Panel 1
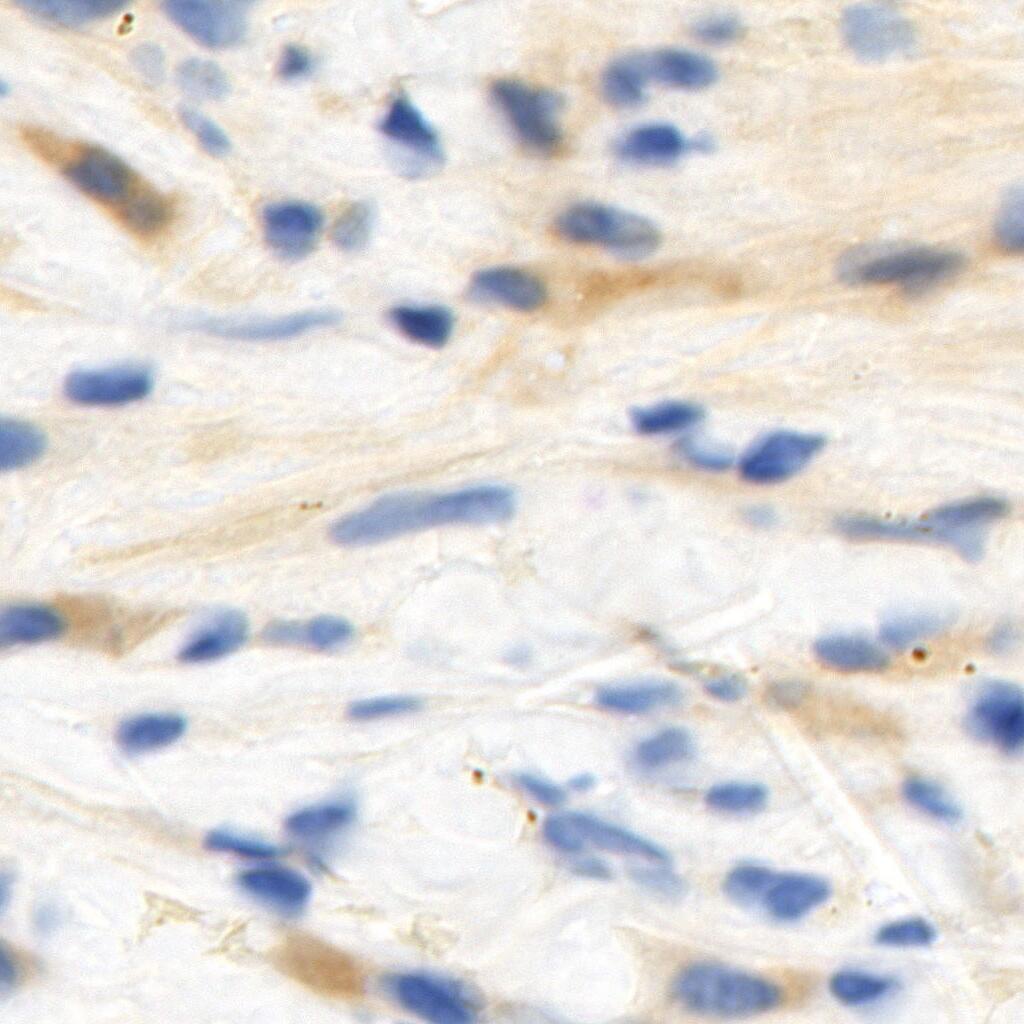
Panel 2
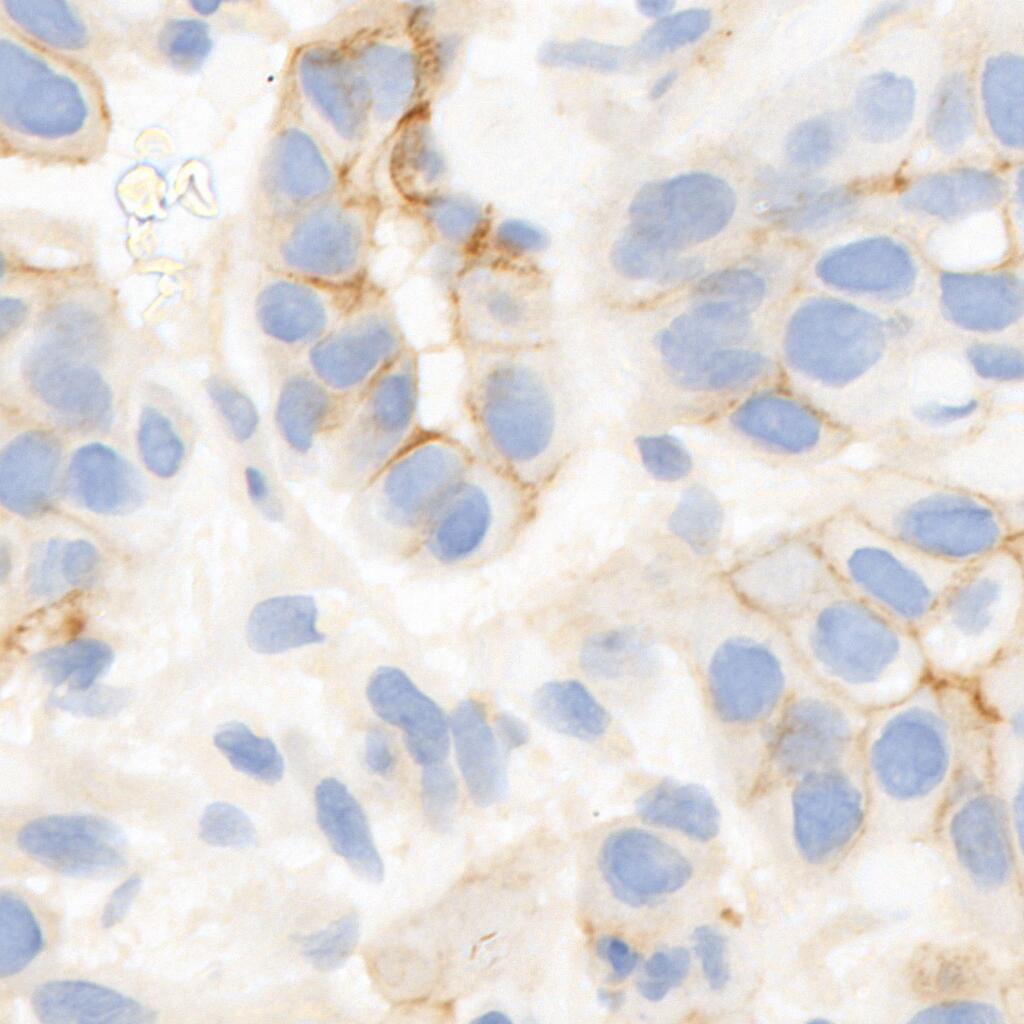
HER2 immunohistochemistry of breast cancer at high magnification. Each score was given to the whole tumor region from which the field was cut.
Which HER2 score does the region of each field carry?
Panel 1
The region is negative for HER2 by immunohistochemistry (score 0).
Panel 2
The region scores 1+, which is negative.